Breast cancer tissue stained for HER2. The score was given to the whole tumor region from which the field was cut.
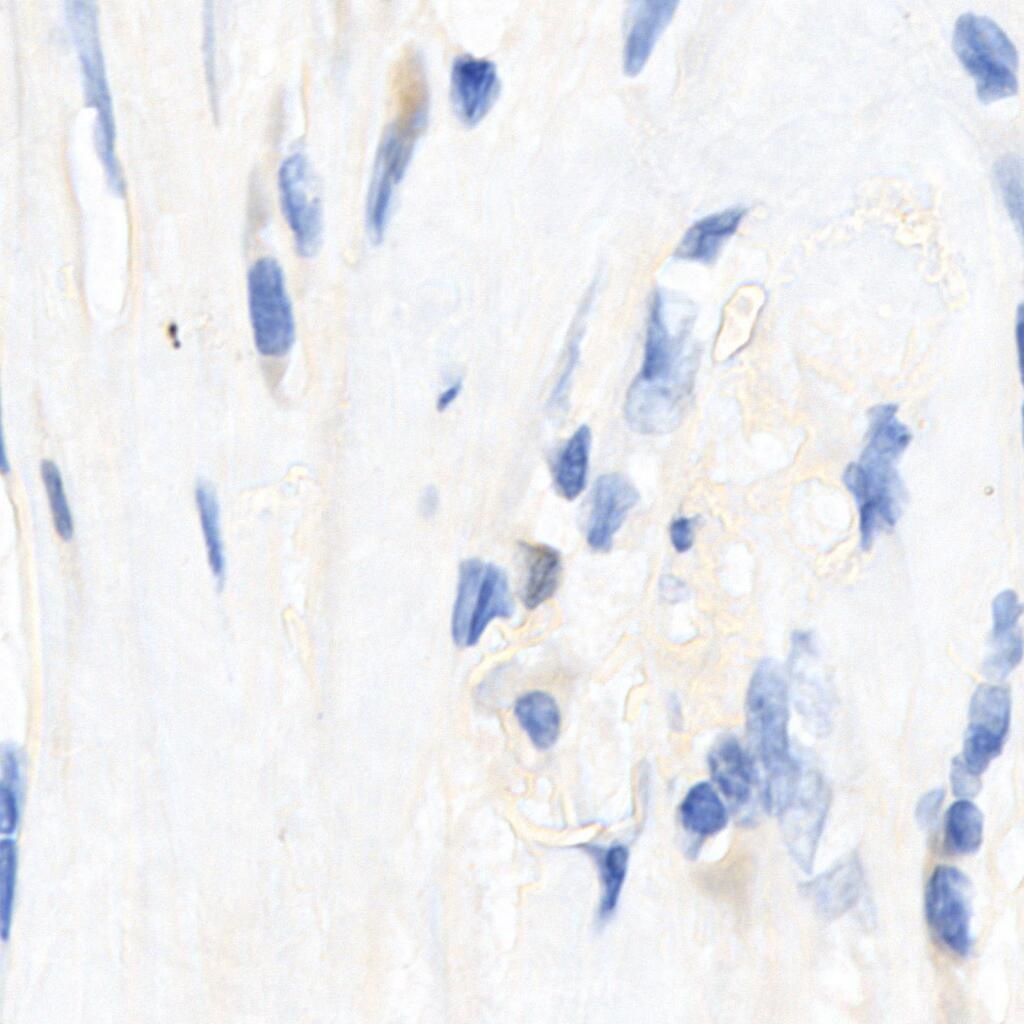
The region is negative for HER2 by immunohistochemistry (score 0).